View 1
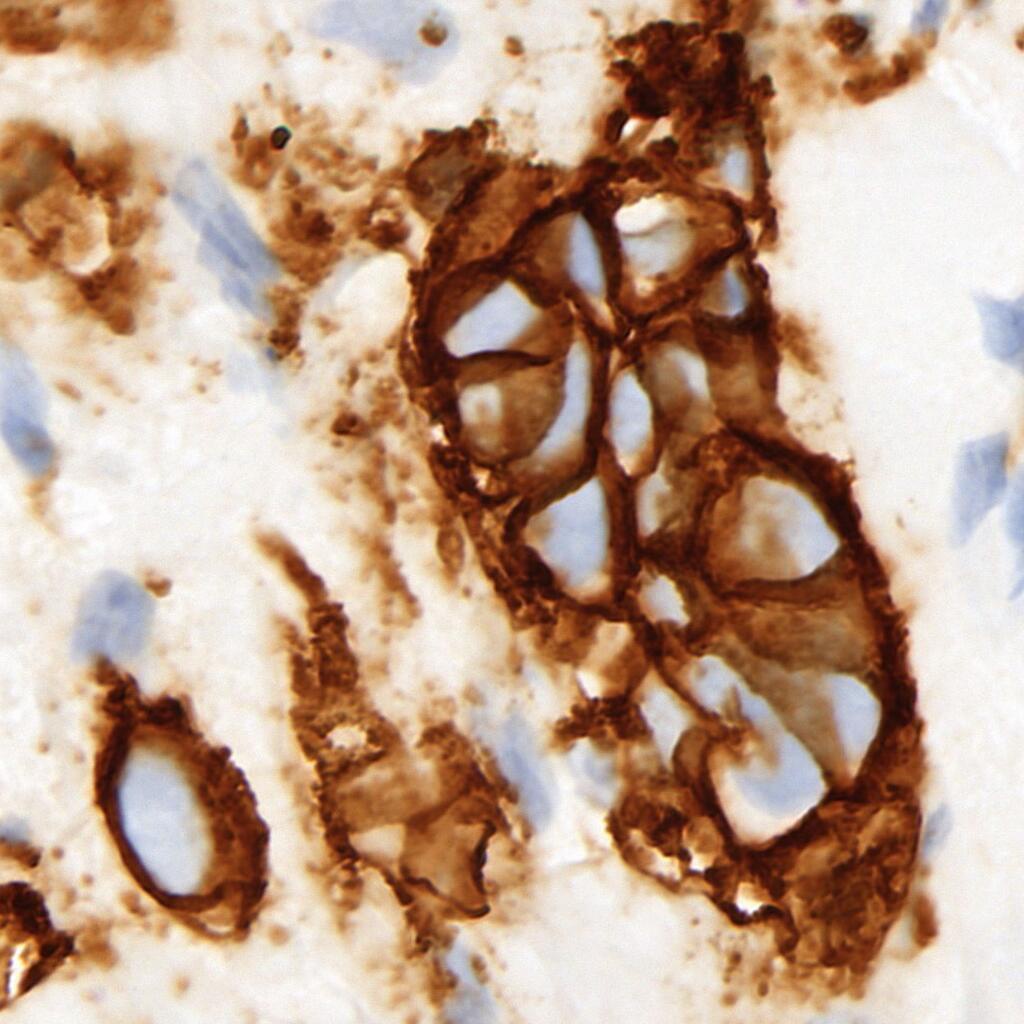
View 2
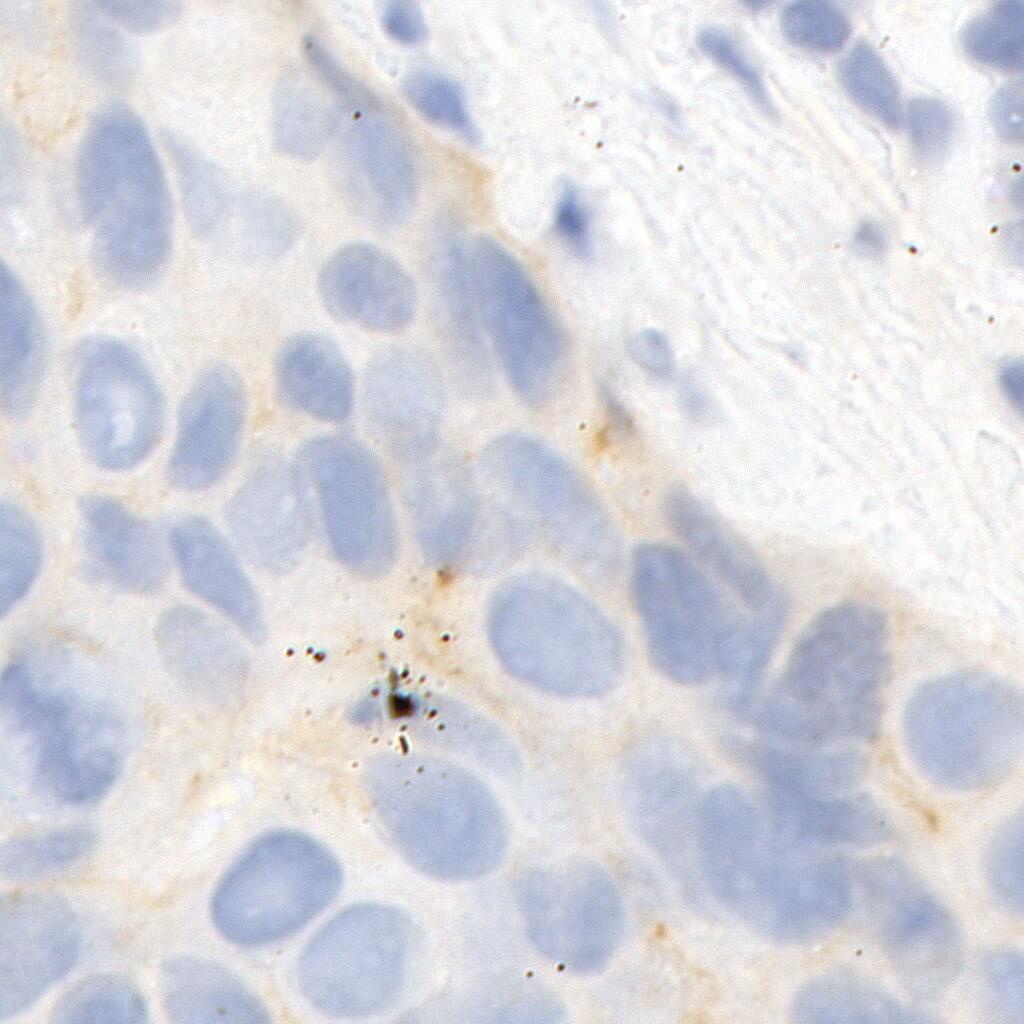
Breast cancer tissue stained for HER2.
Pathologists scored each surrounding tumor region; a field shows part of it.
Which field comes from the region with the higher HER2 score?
The region of View 1 (3+) scores higher than the region of View 2 (0).
View 1: positive.
View 2: negative.